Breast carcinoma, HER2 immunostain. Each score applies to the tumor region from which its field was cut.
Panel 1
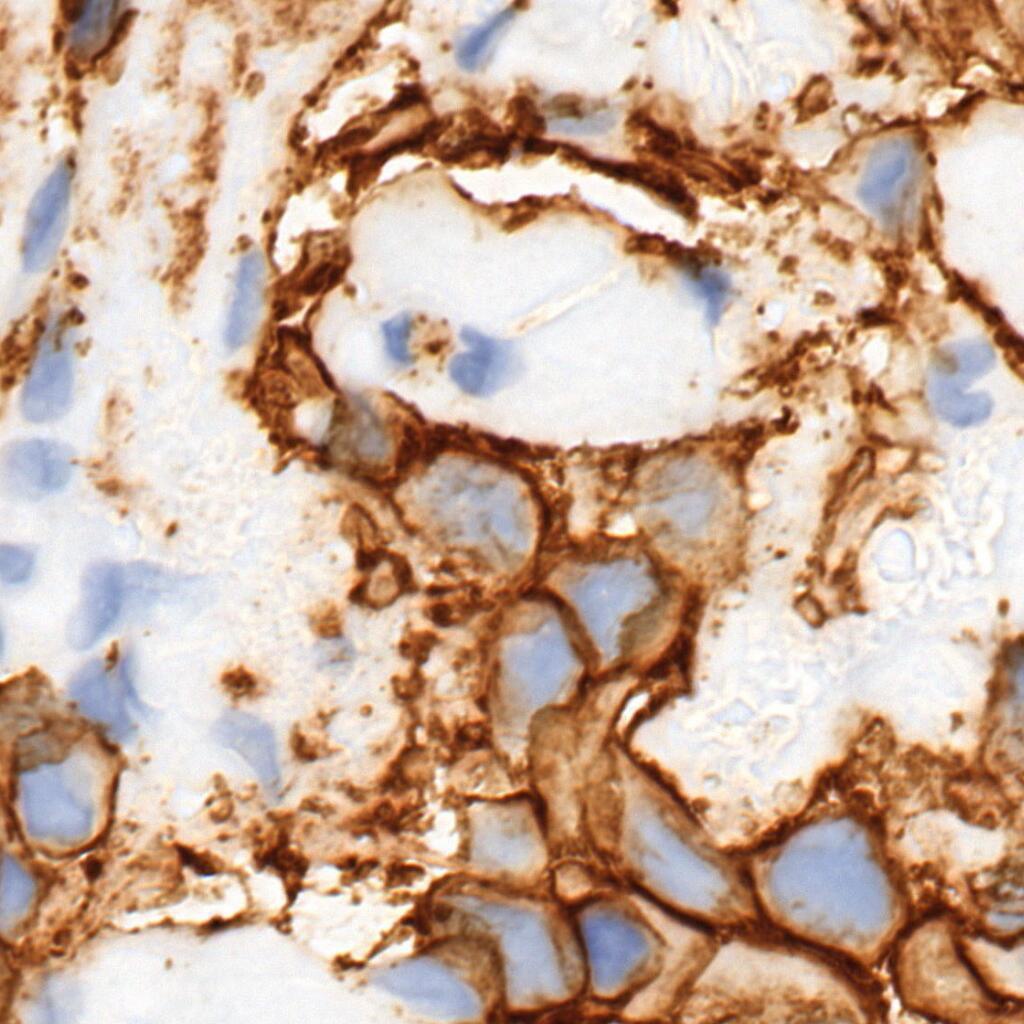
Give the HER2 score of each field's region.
The region scores 3+, a score defined as strong, complete circumferential membrane staining in more than 10% of tumor cells. The result is positive.
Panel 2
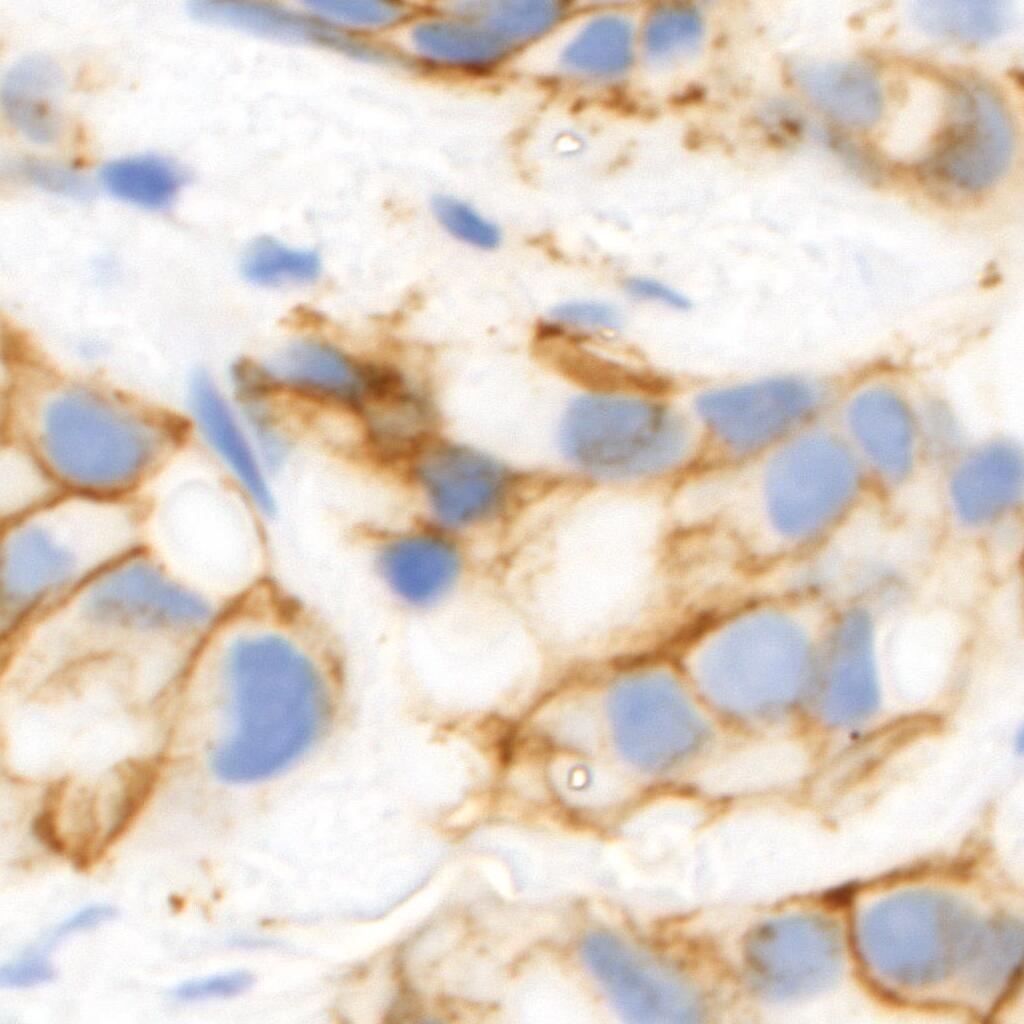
The region is equivocal for HER2 by immunohistochemistry (score 2+).